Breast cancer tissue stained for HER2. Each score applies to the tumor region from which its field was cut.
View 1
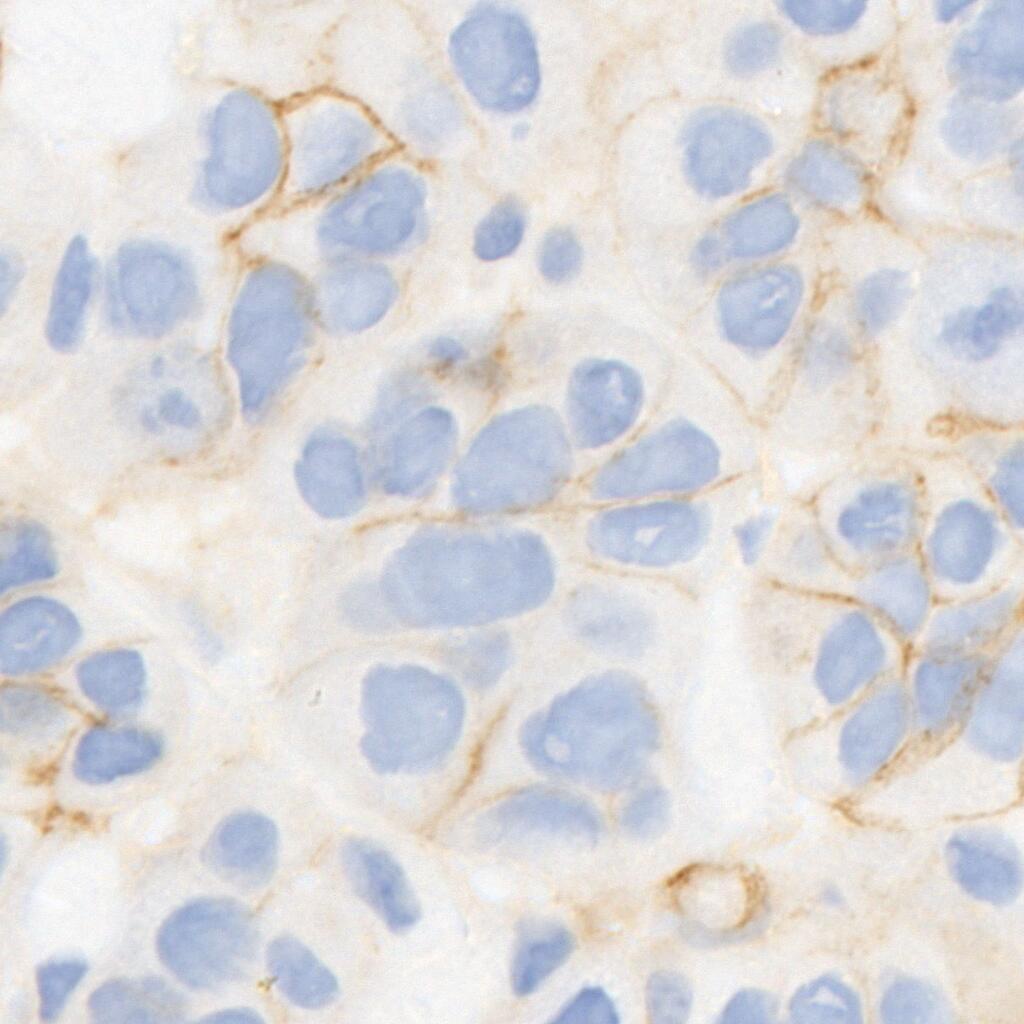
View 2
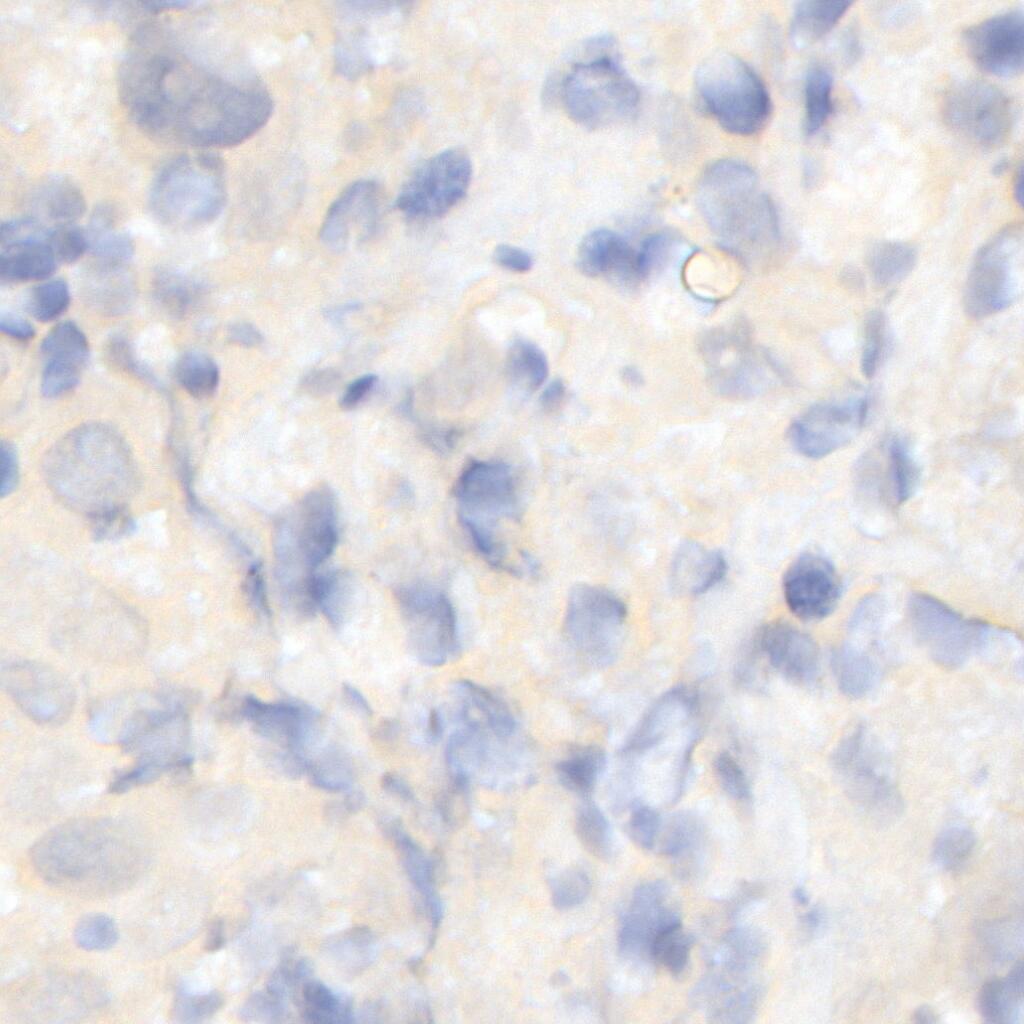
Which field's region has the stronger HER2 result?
The region of View 1 (1+) scores higher than the region of View 2 (0).
View 1: negative.
View 2: negative.